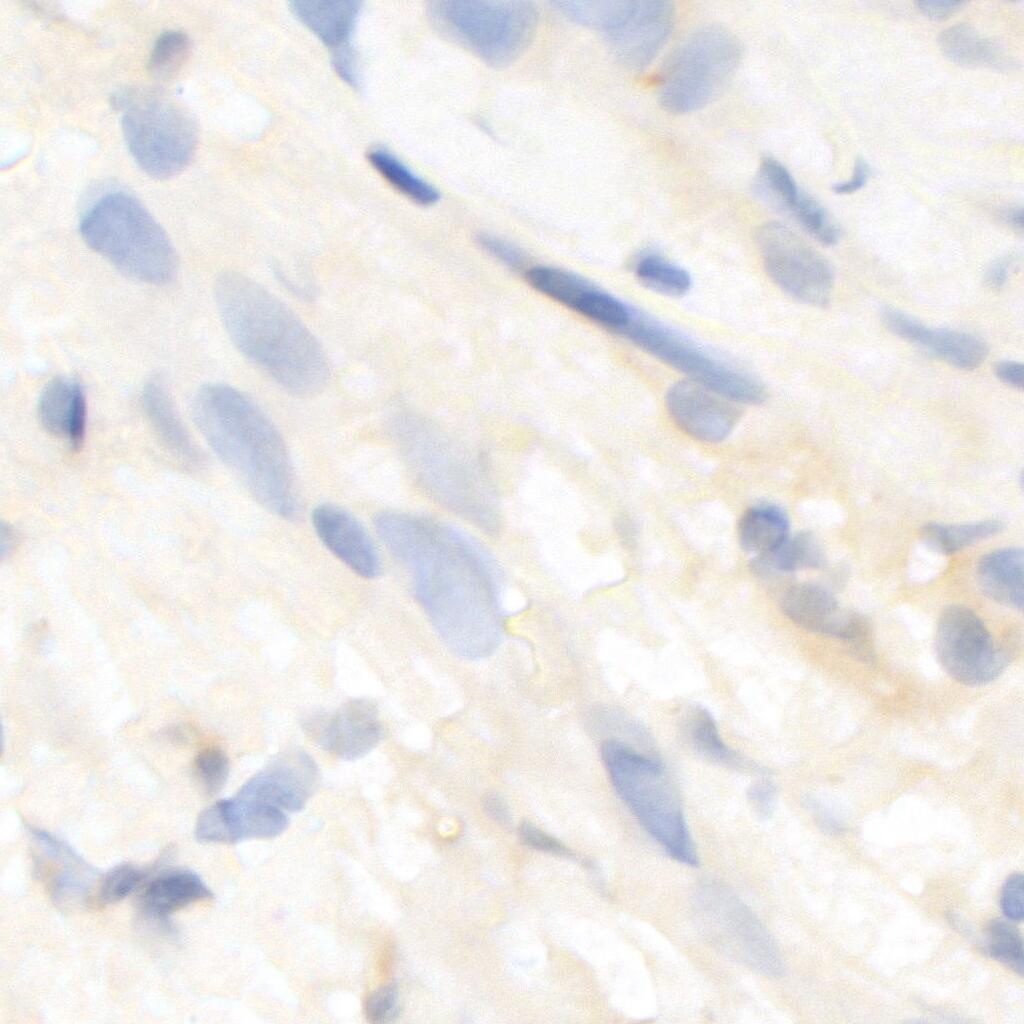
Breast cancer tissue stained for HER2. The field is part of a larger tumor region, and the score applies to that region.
{"region_her2_ihc_score": "0", "interpretation": "negative"}